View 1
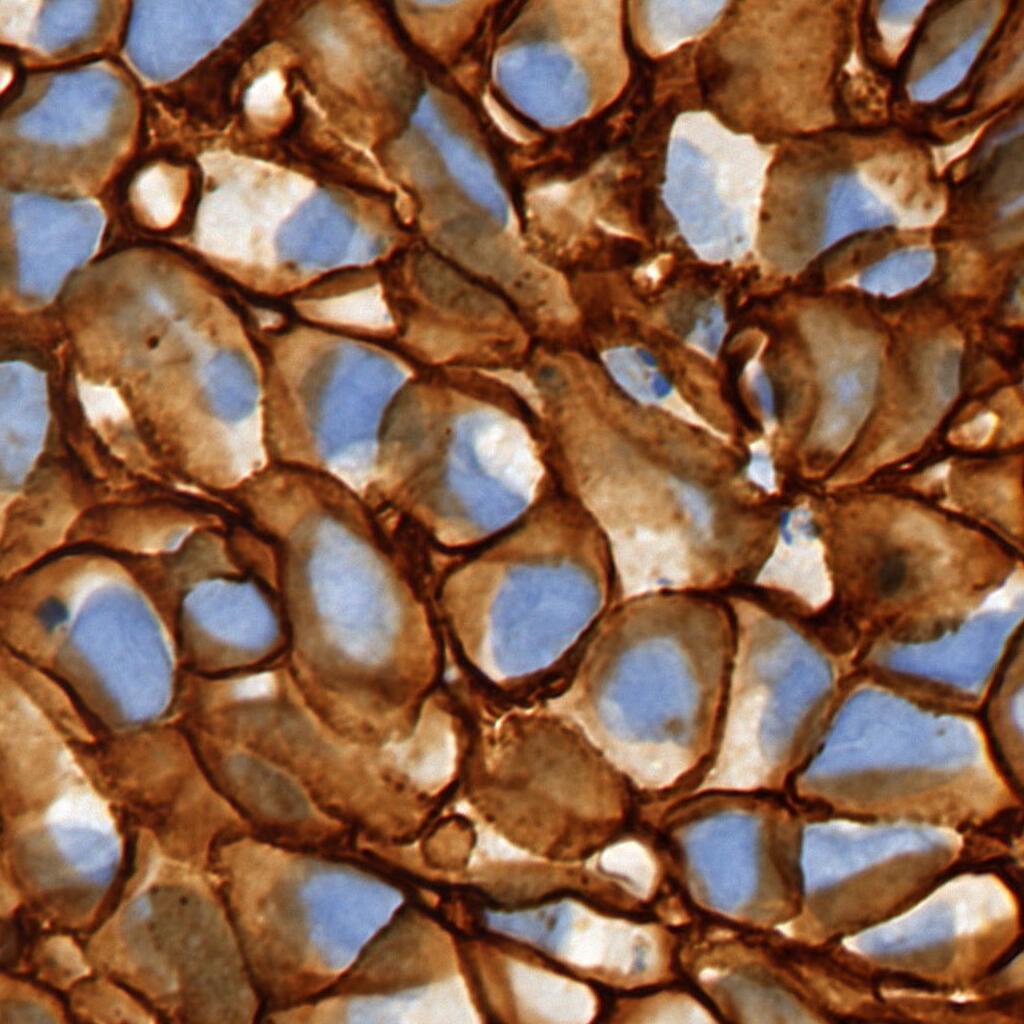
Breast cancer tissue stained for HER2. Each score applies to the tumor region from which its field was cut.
Region's HER2 IHC score: 3+ (positive).
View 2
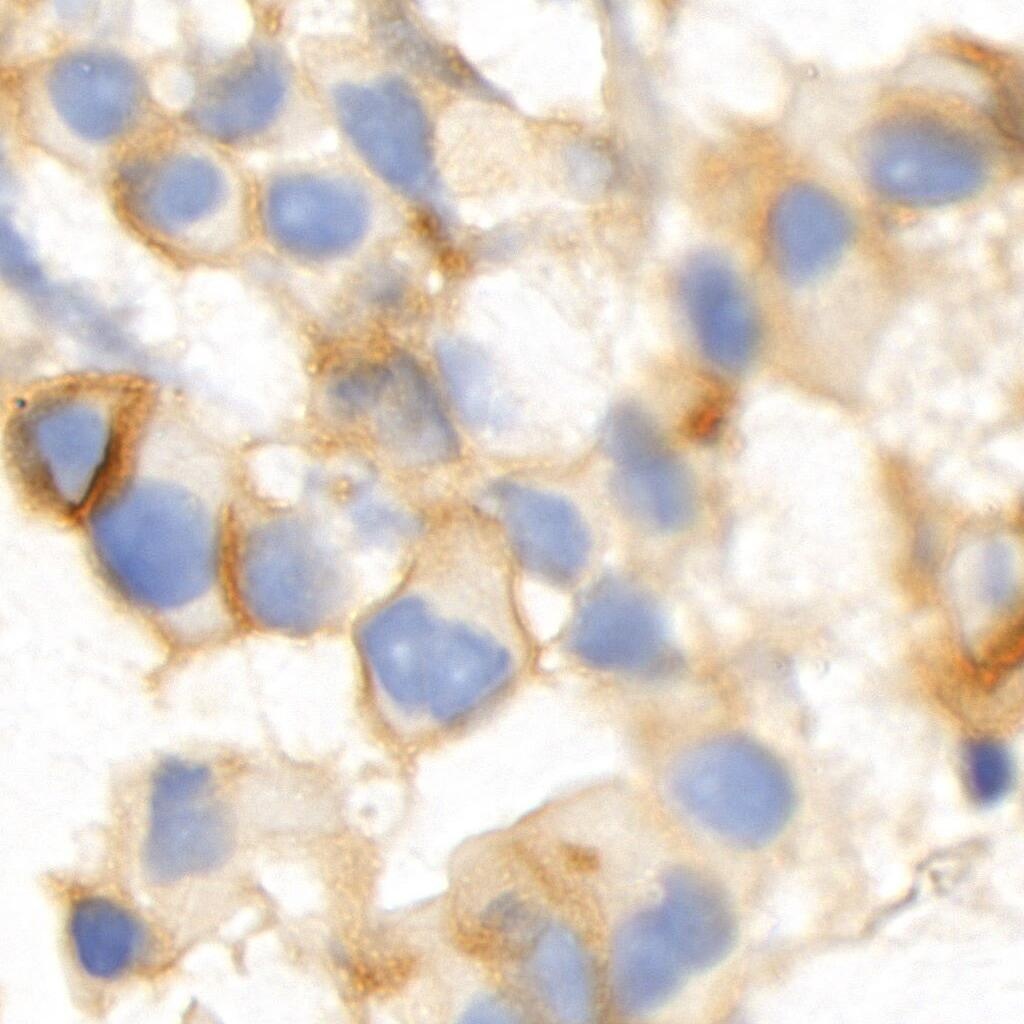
HER2 score of the region: 2+ (equivocal).
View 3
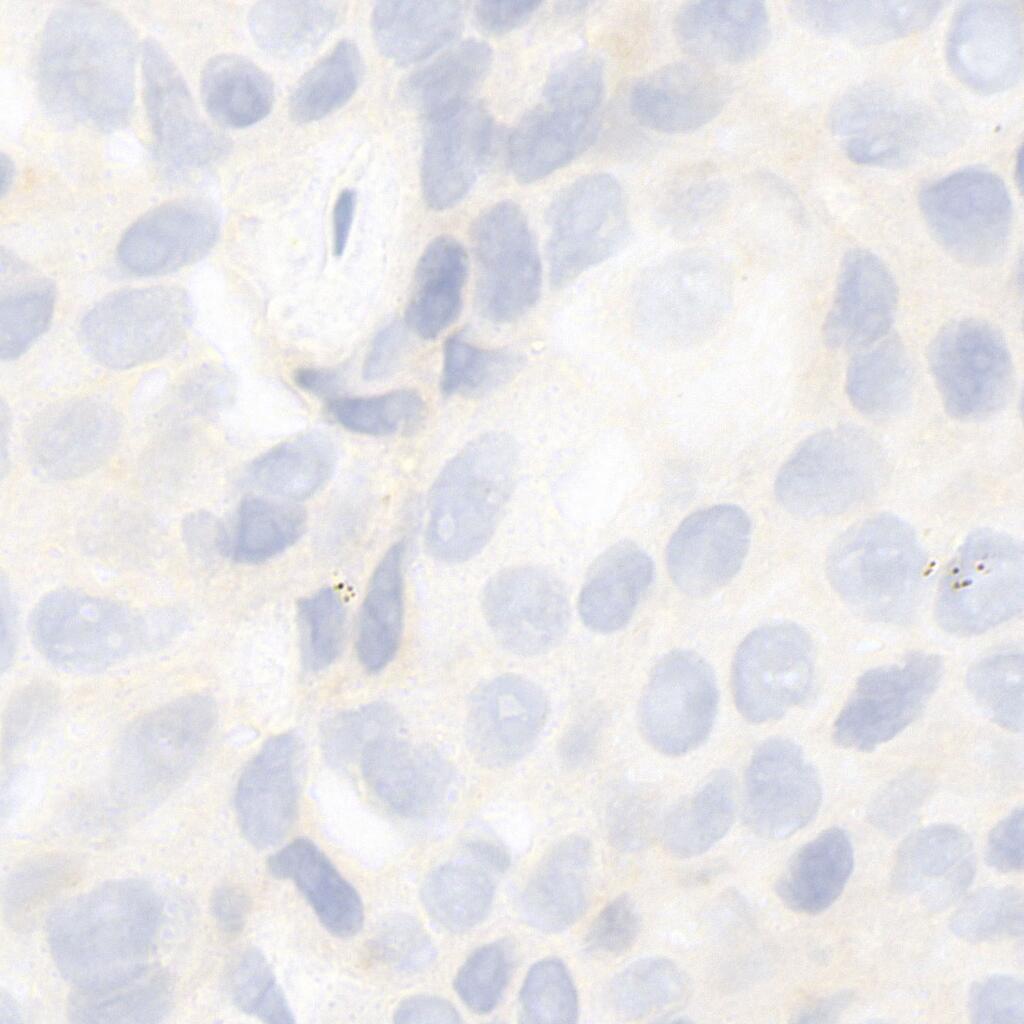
IHC score of the tumor region: 0, negative.